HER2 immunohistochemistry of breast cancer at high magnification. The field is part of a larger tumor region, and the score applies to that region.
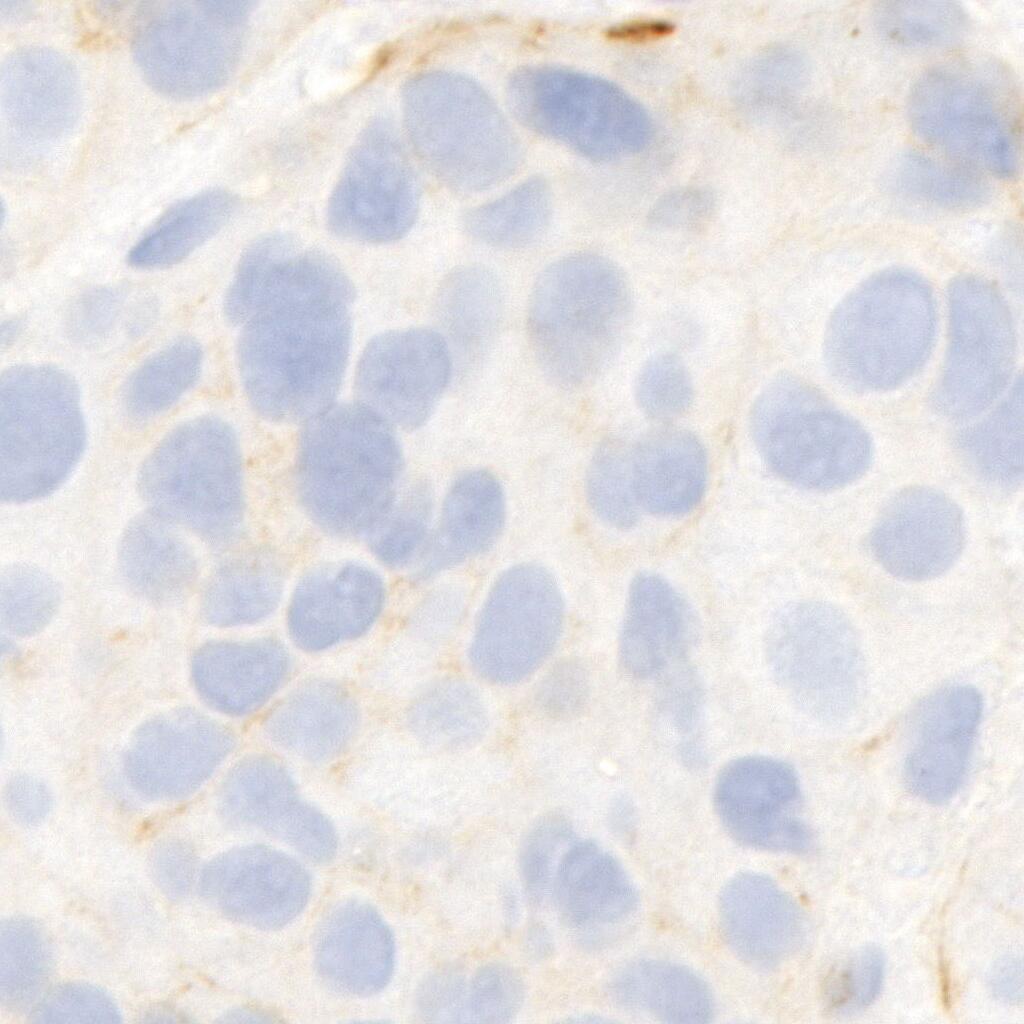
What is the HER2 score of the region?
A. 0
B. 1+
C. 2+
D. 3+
B. 1+